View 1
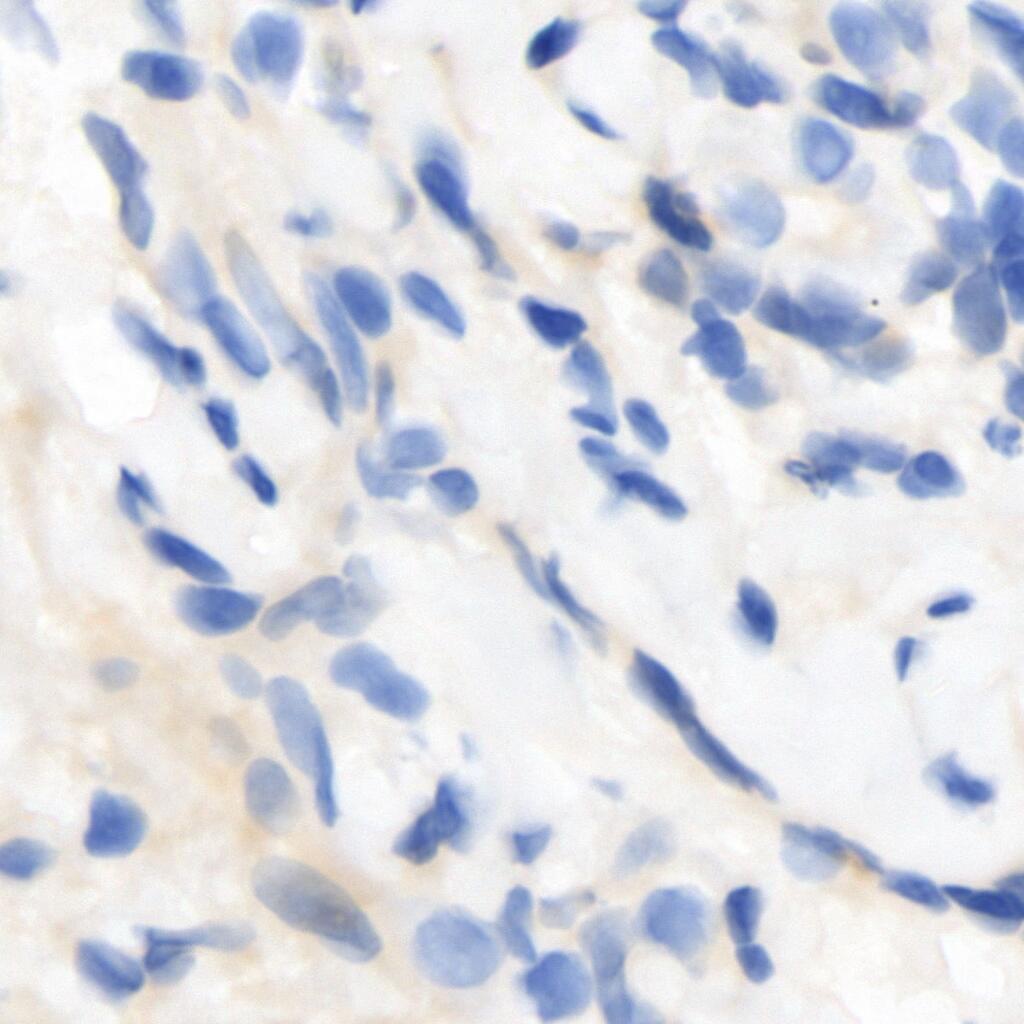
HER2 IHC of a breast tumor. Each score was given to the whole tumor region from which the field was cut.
The region scores 0, which is negative.
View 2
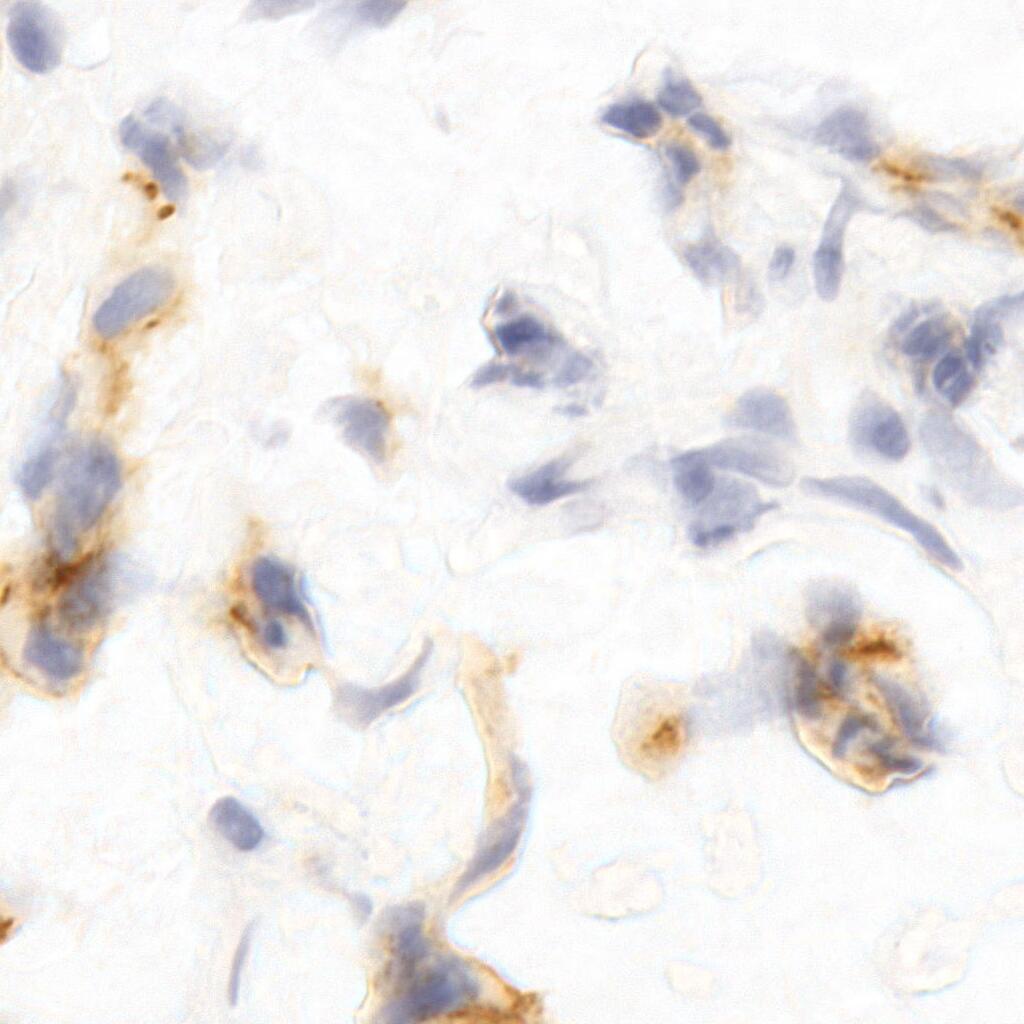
IHC score of the tumor region: 1+, negative. This score means faint or weak, incomplete membrane staining.
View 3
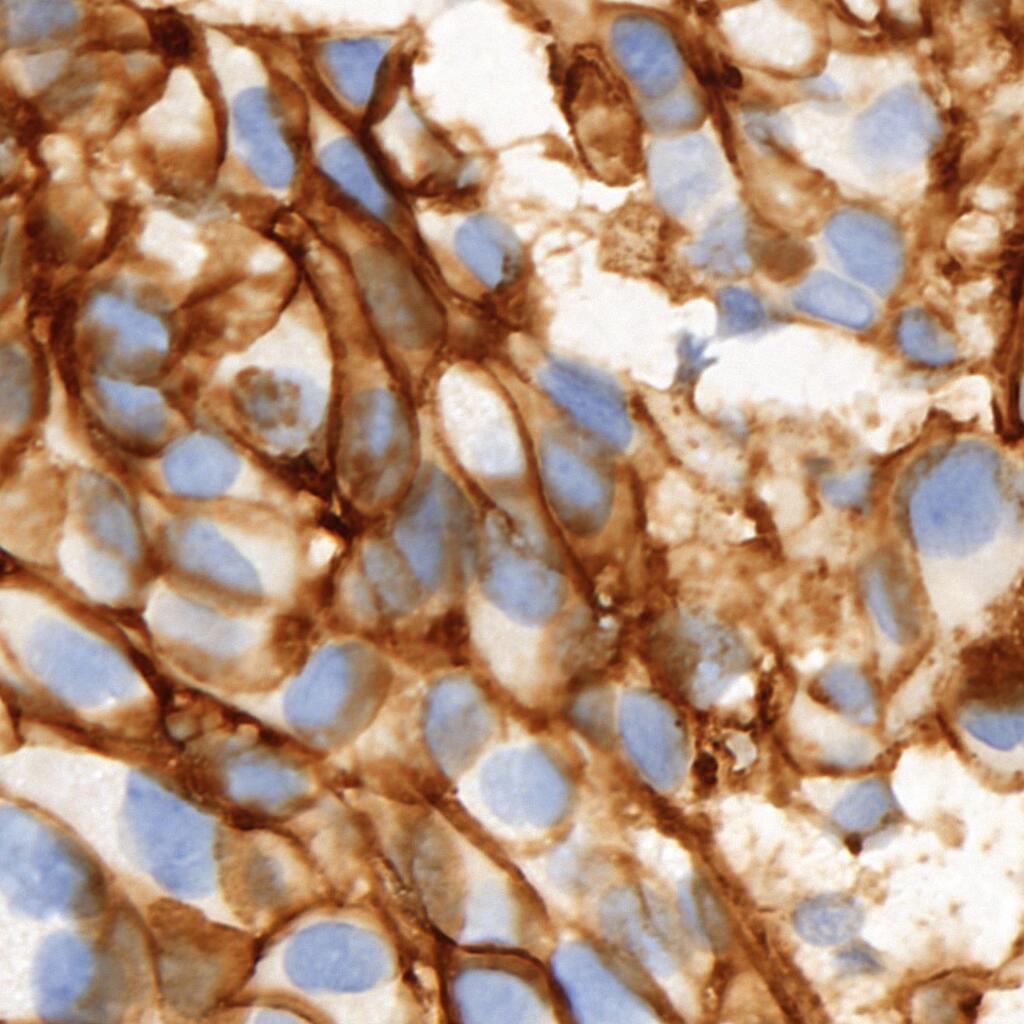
Region's HER2 IHC score: 3+, positive.